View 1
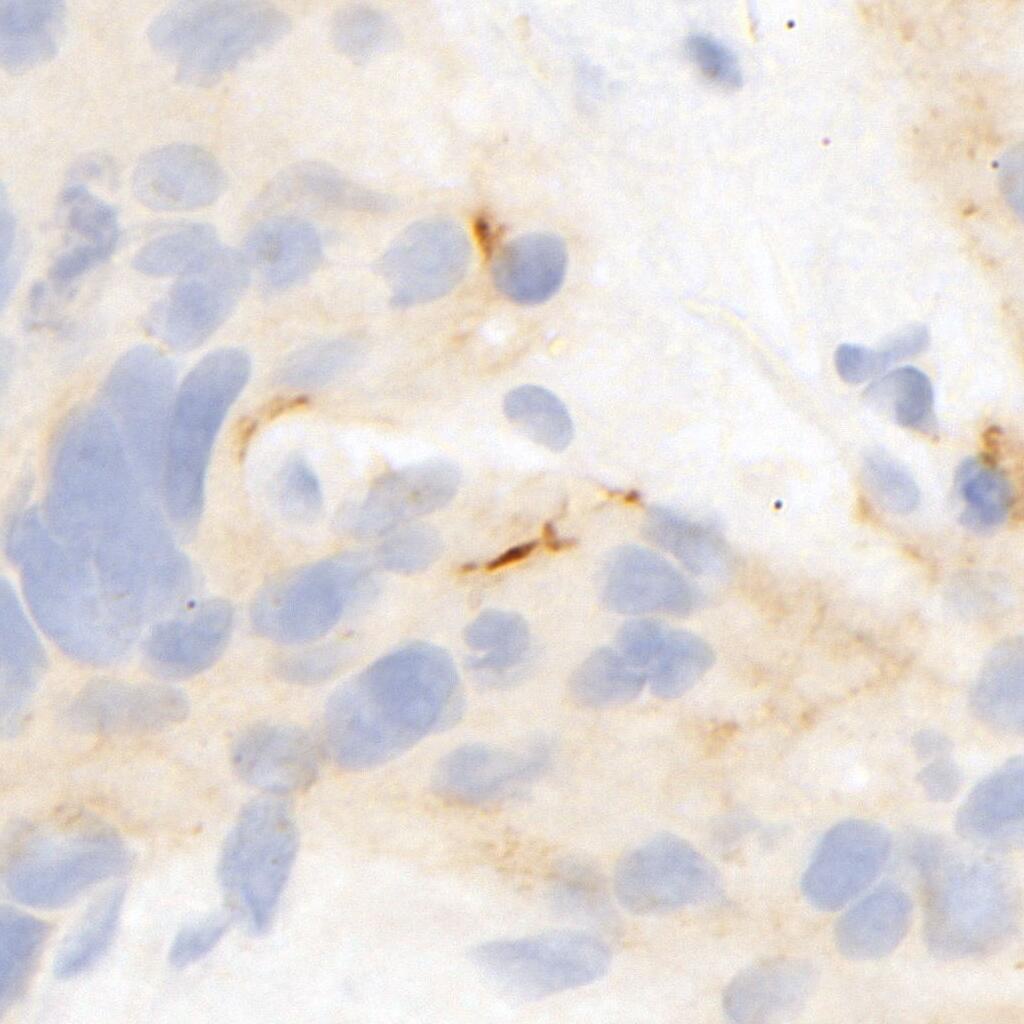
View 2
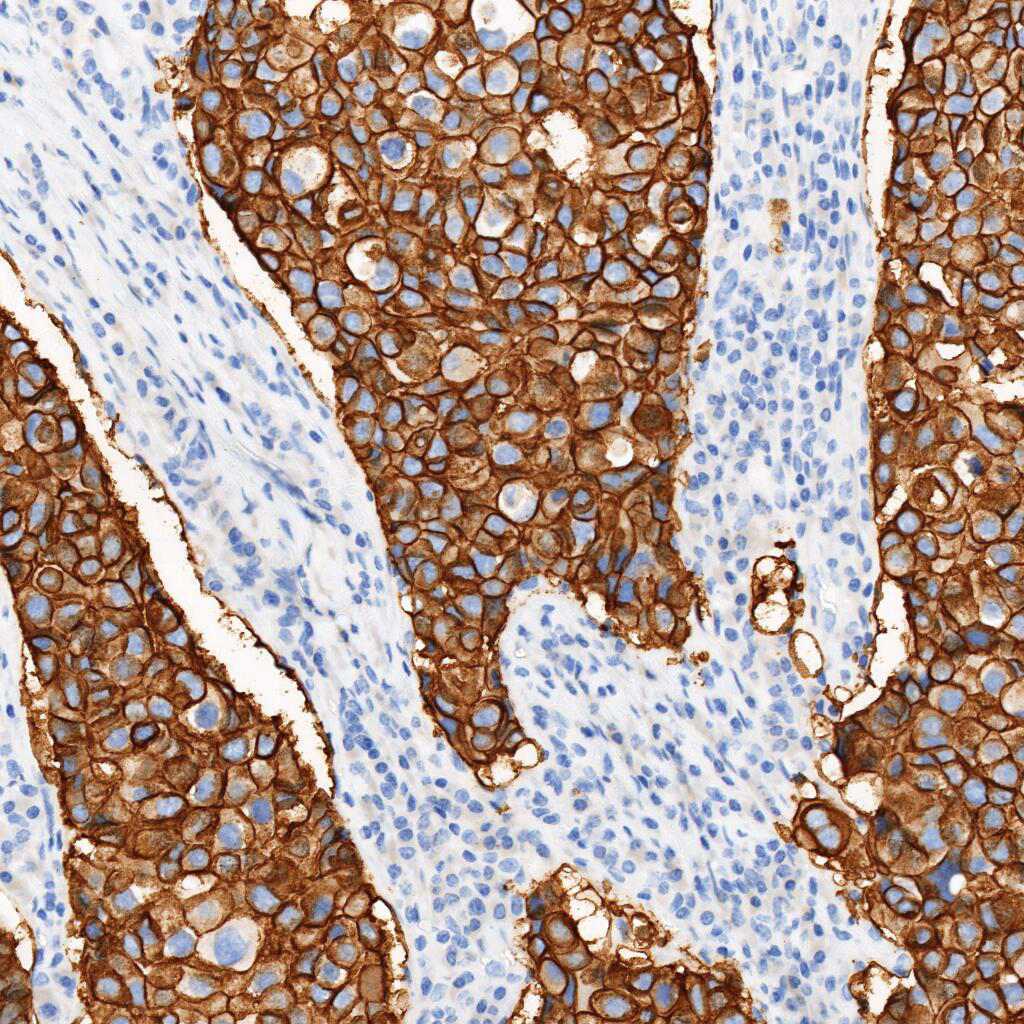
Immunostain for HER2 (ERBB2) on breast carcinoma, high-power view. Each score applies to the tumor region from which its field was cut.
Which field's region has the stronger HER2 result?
The region of View 2 (3+) scores higher than the region of View 1 (1+).
View 1: negative.
View 2: positive.